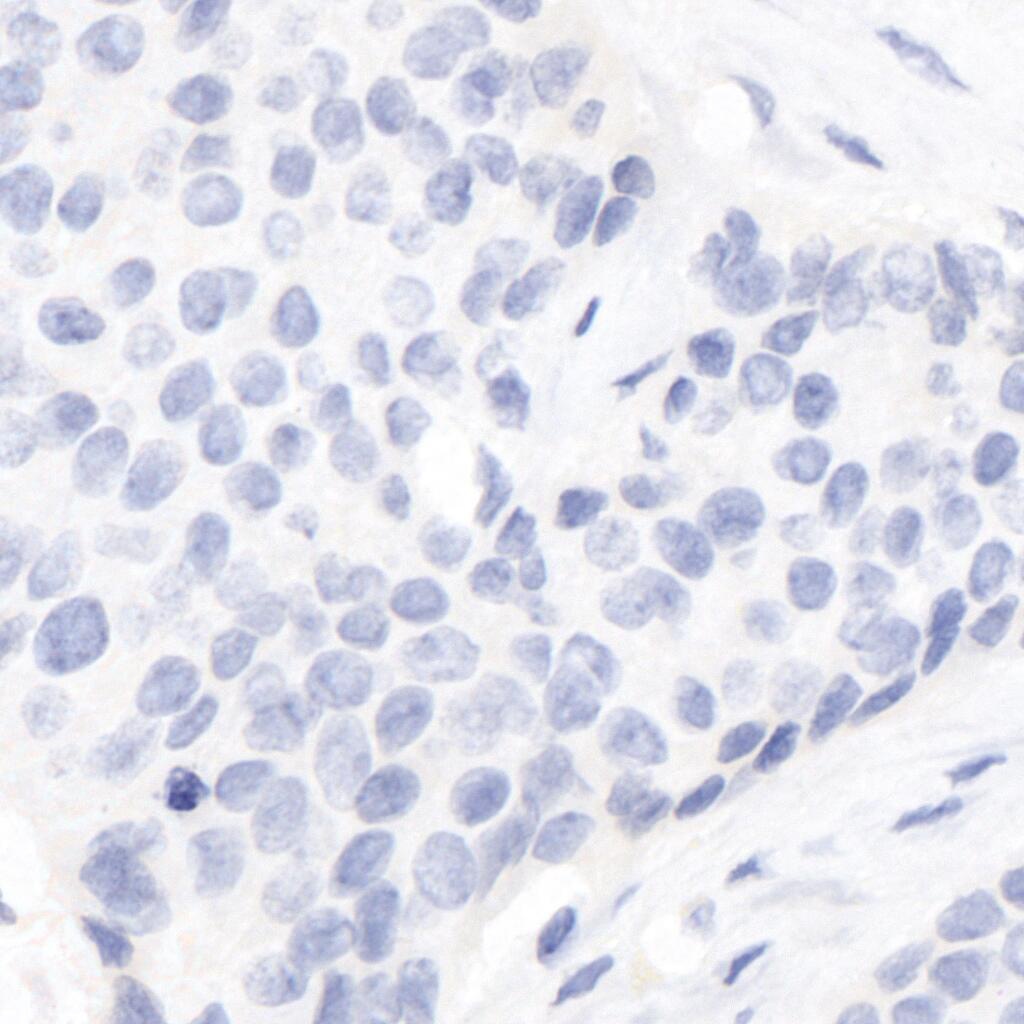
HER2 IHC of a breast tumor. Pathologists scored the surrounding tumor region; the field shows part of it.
The region is negative for HER2 by immunohistochemistry (score 0).